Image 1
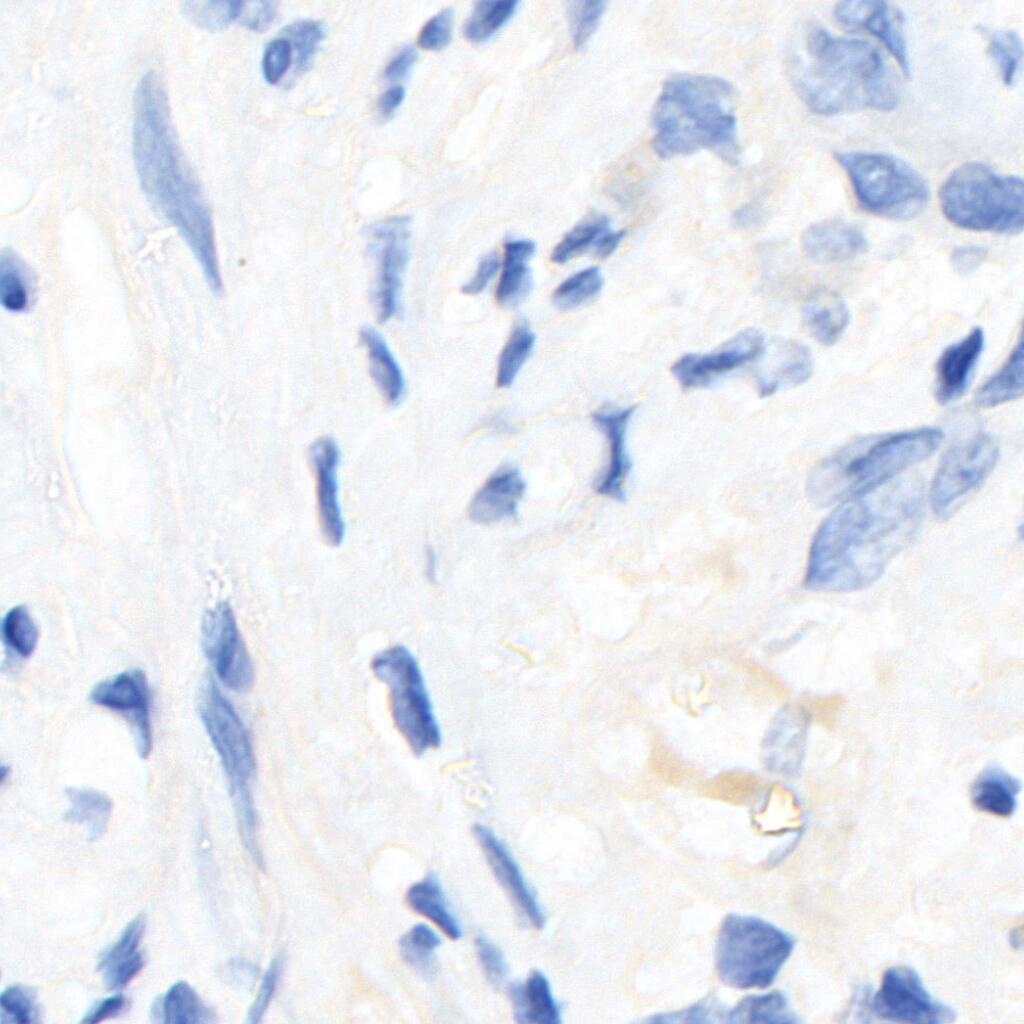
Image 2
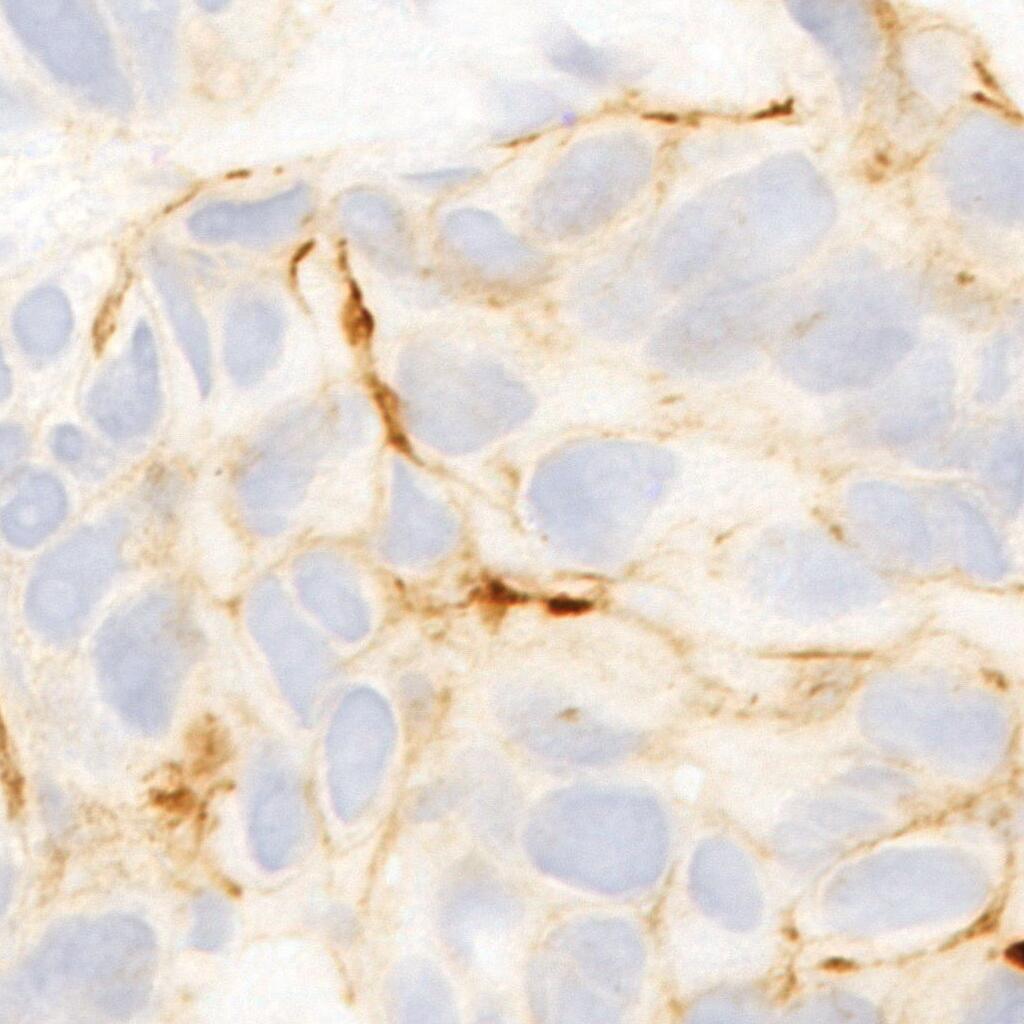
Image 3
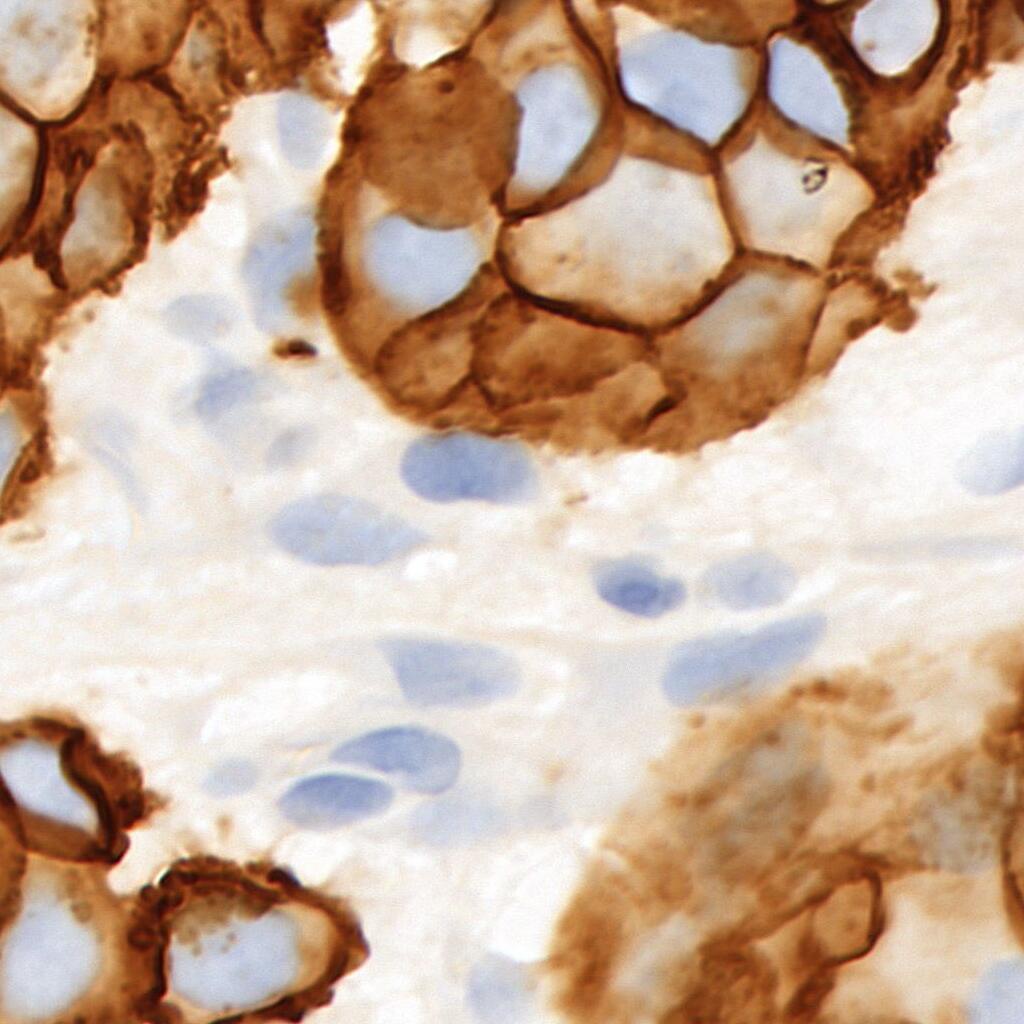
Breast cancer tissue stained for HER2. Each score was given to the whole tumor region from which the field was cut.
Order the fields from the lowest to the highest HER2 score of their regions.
Image 1 (0), Image 2 (1+), Image 3 (3+).
Image 1: negative.
Image 2: negative.
Image 3: positive.